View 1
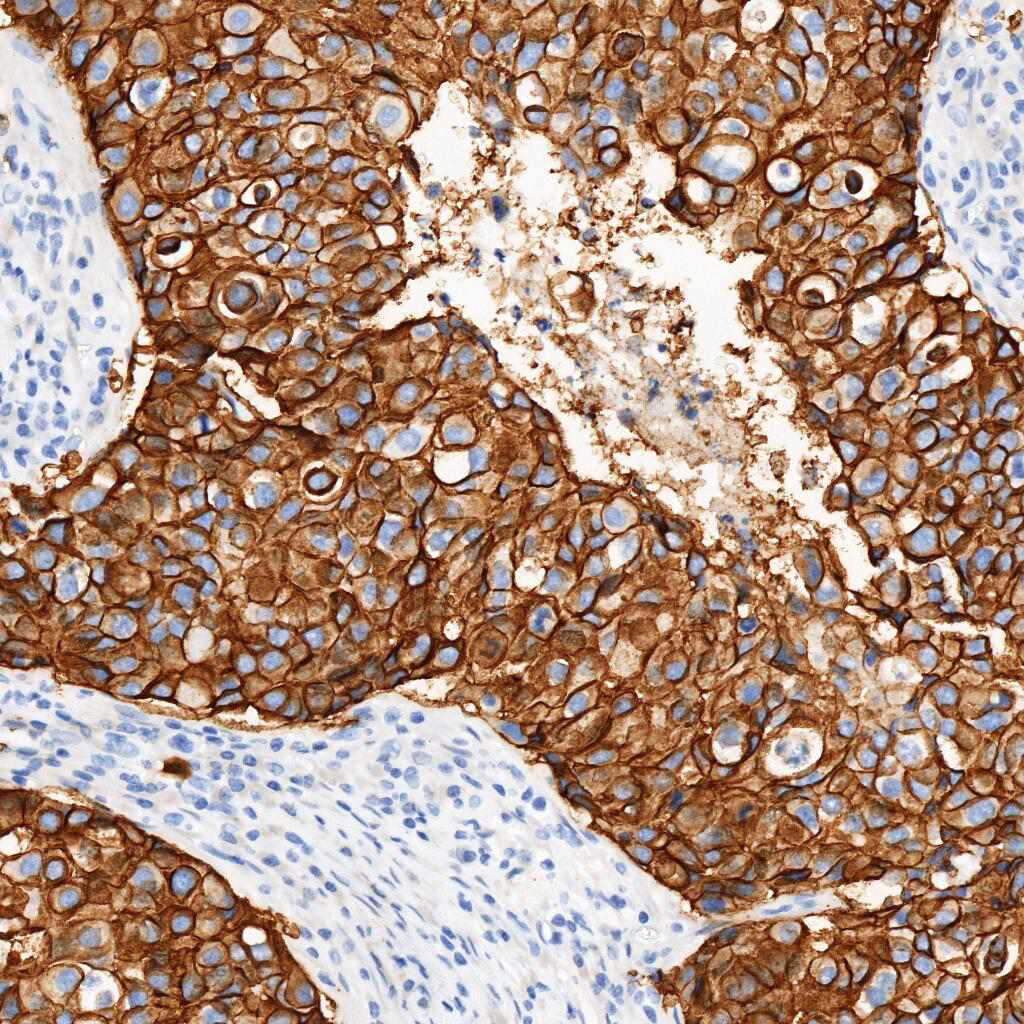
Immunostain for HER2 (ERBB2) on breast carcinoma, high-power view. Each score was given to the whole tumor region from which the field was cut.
{"region_her2_ihc_score": "3+", "interpretation": "positive"}
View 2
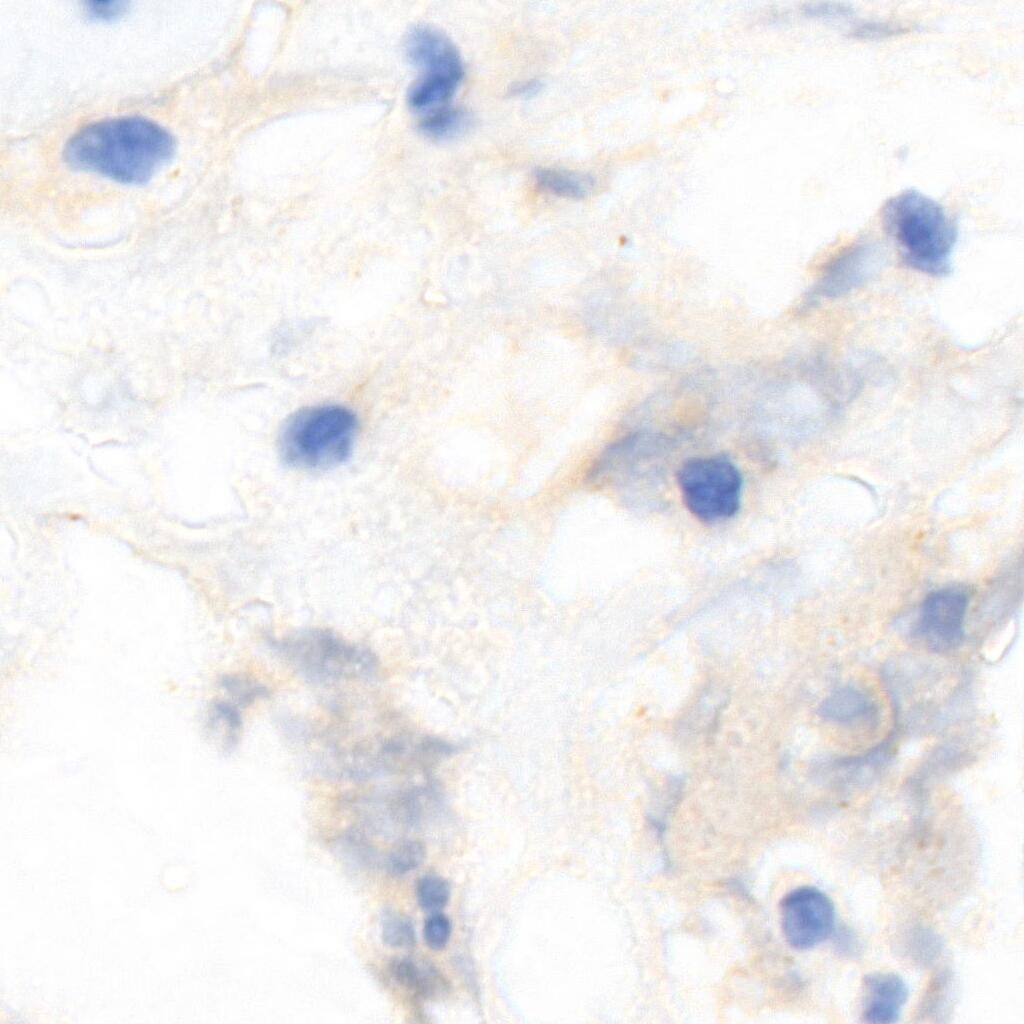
{"region_her2_ihc_score": "0", "interpretation": "negative"}
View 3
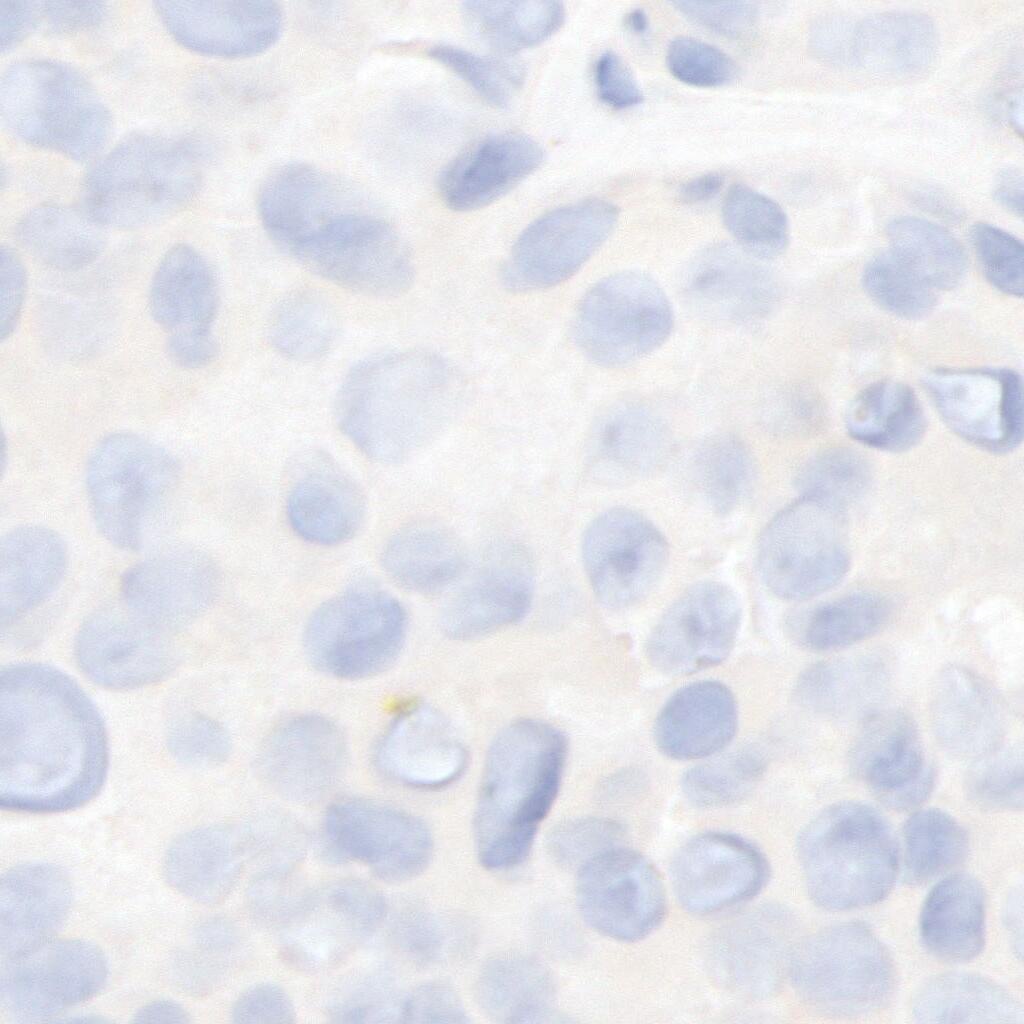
{"region_her2_ihc_score": "0", "interpretation": "negative"}
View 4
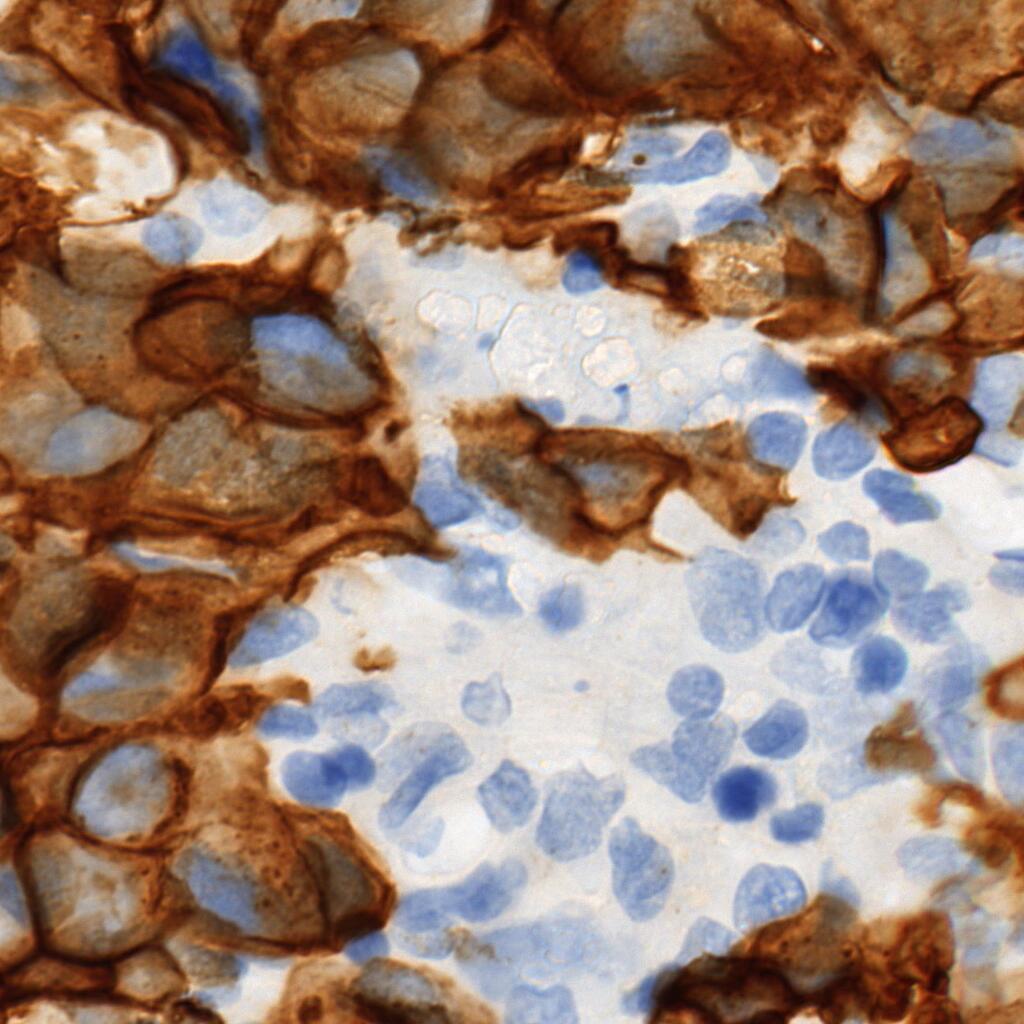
{"region_her2_score": "3+", "interpretation": "positive"}